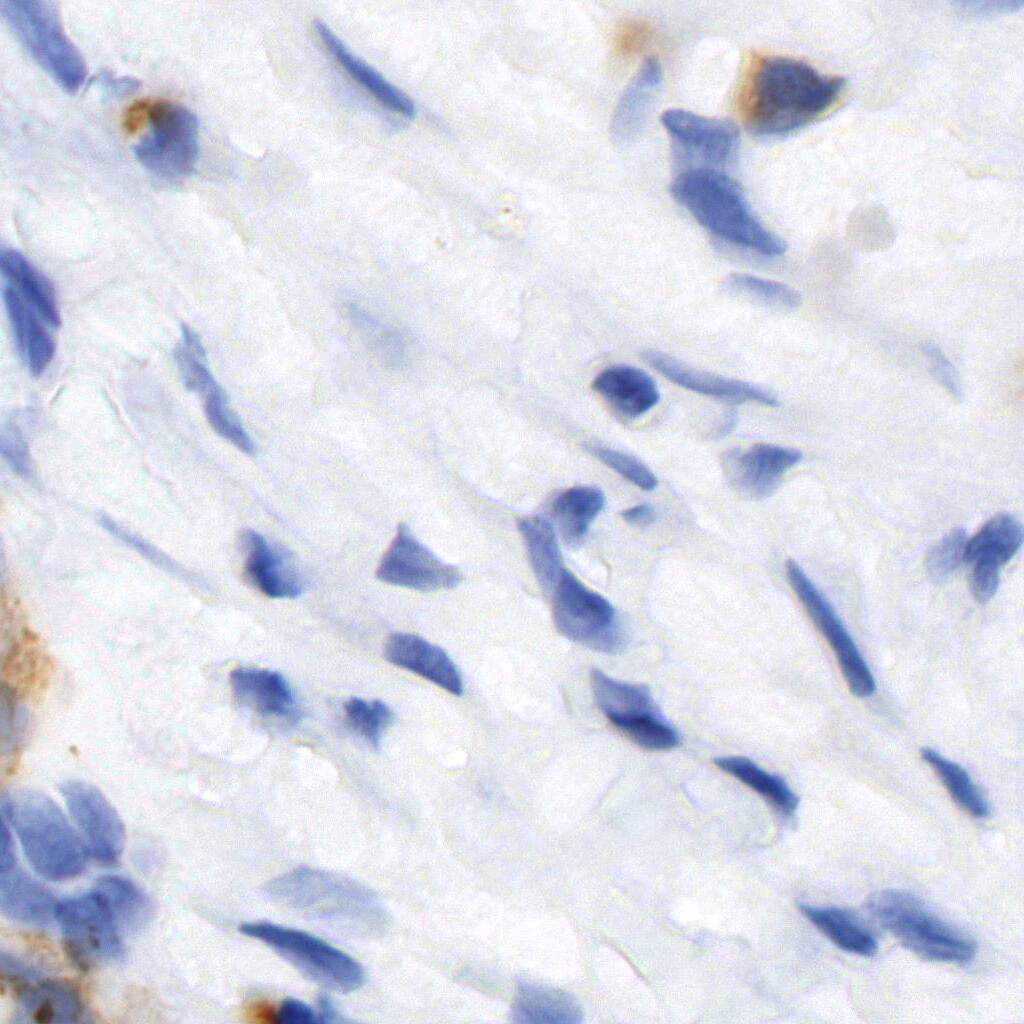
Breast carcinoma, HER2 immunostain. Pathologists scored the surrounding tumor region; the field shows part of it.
HER2 score of the region: 1+
Interpretation: negative